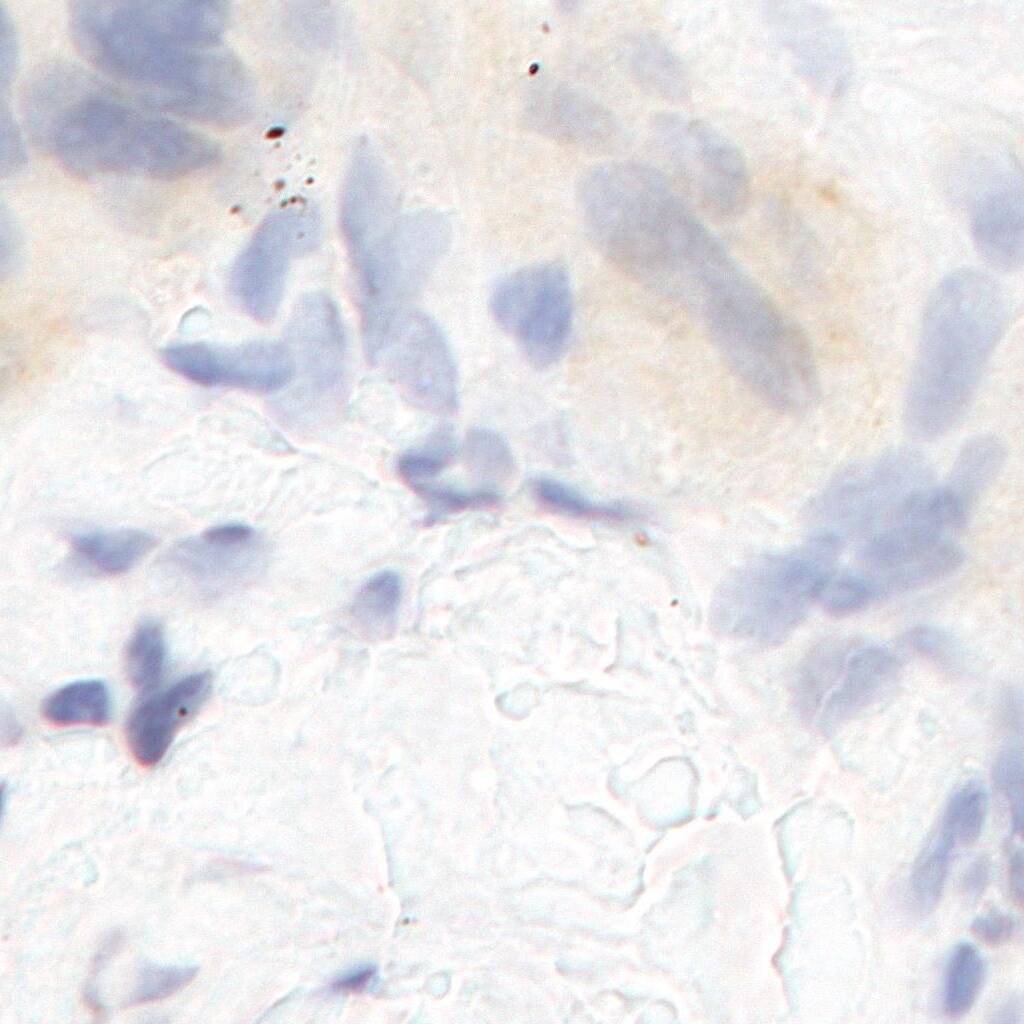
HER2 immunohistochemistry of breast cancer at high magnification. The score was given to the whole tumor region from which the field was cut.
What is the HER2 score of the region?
The region scores 0, which is negative.